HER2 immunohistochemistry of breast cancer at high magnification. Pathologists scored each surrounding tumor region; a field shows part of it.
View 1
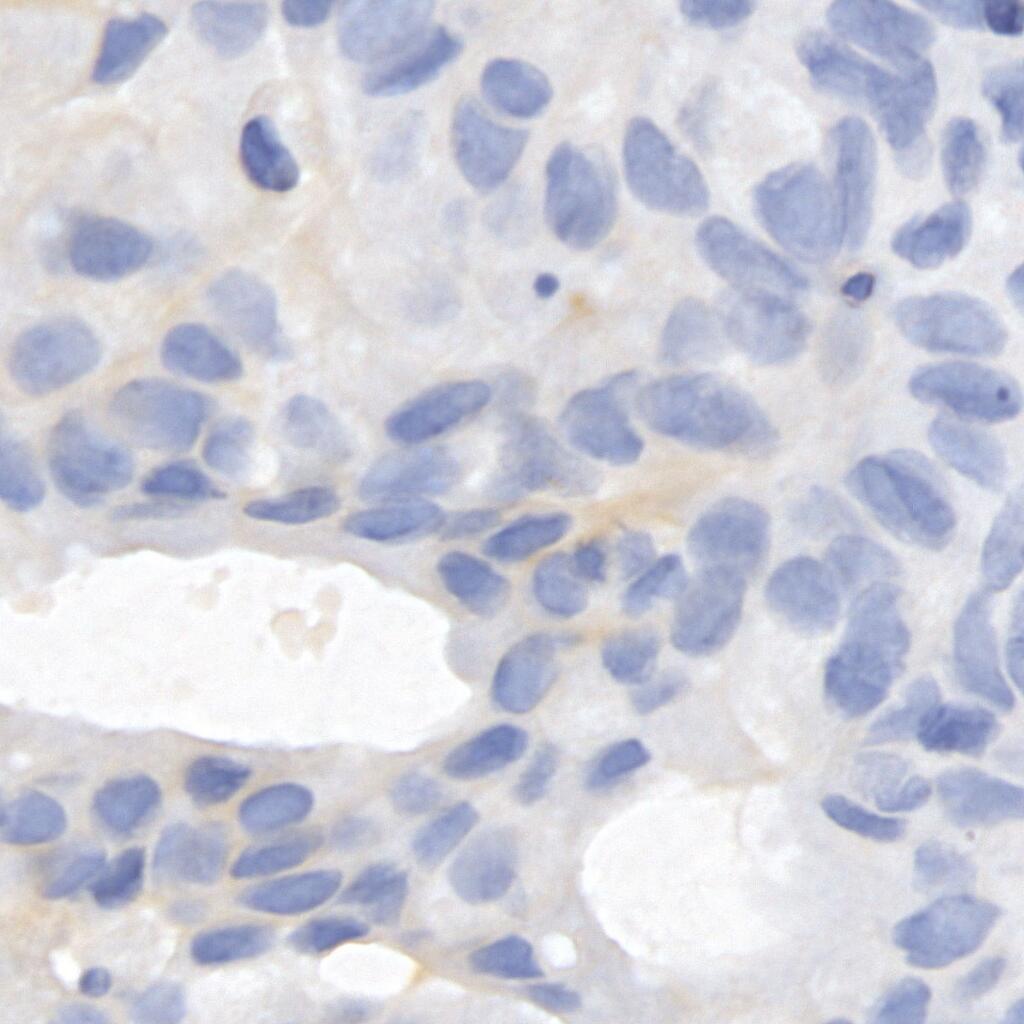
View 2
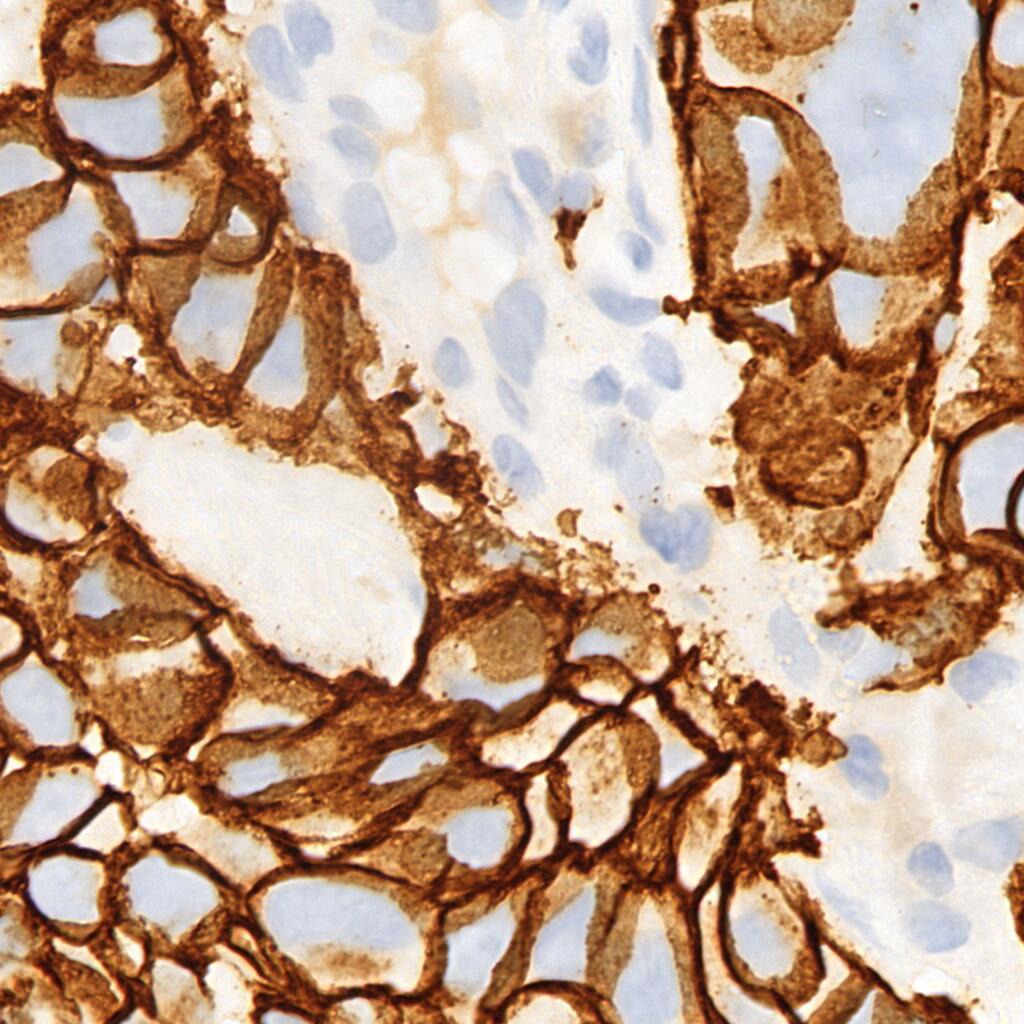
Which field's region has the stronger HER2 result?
The region of View 2 (3+) scores higher than the region of View 1 (0).
View 1: negative.
View 2: positive.